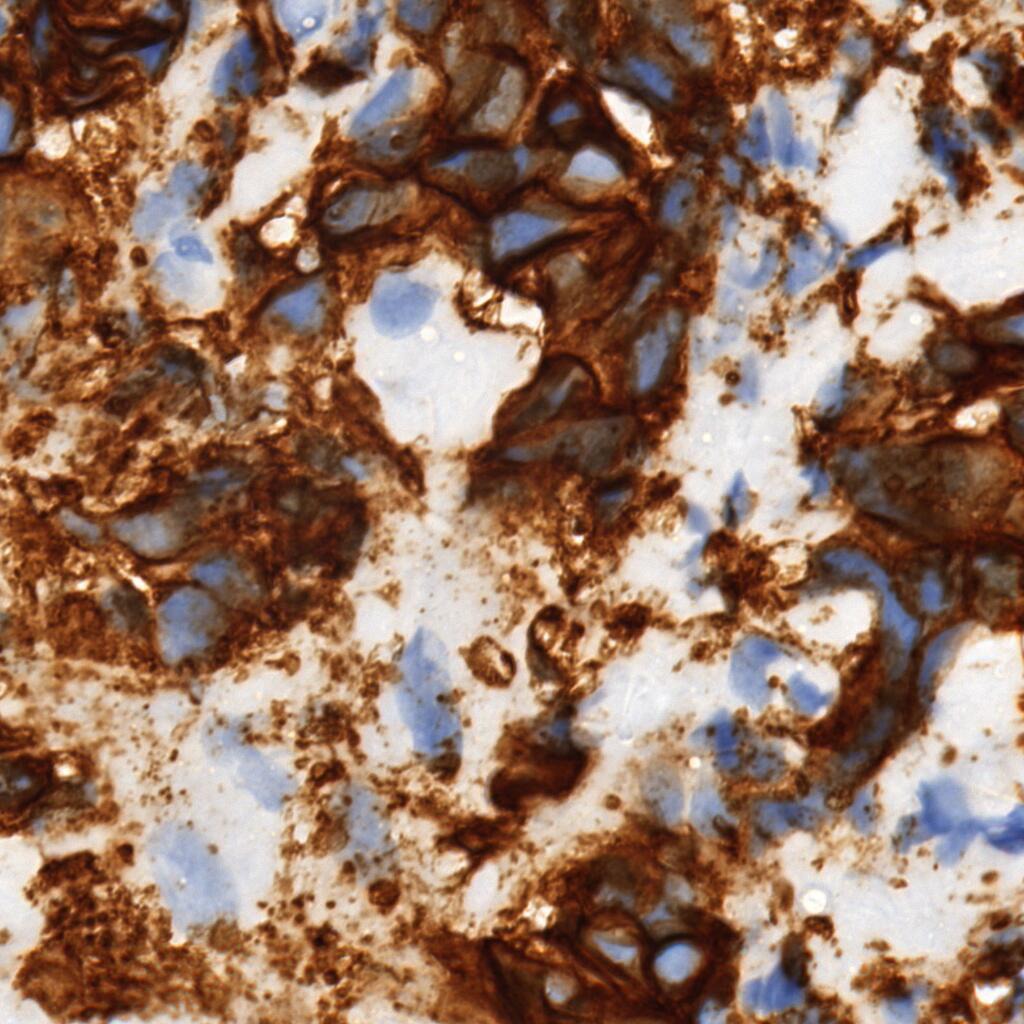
HER2 IHC of a breast tumor.
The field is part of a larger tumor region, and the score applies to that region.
IHC score of the tumor region: 3+, positive.